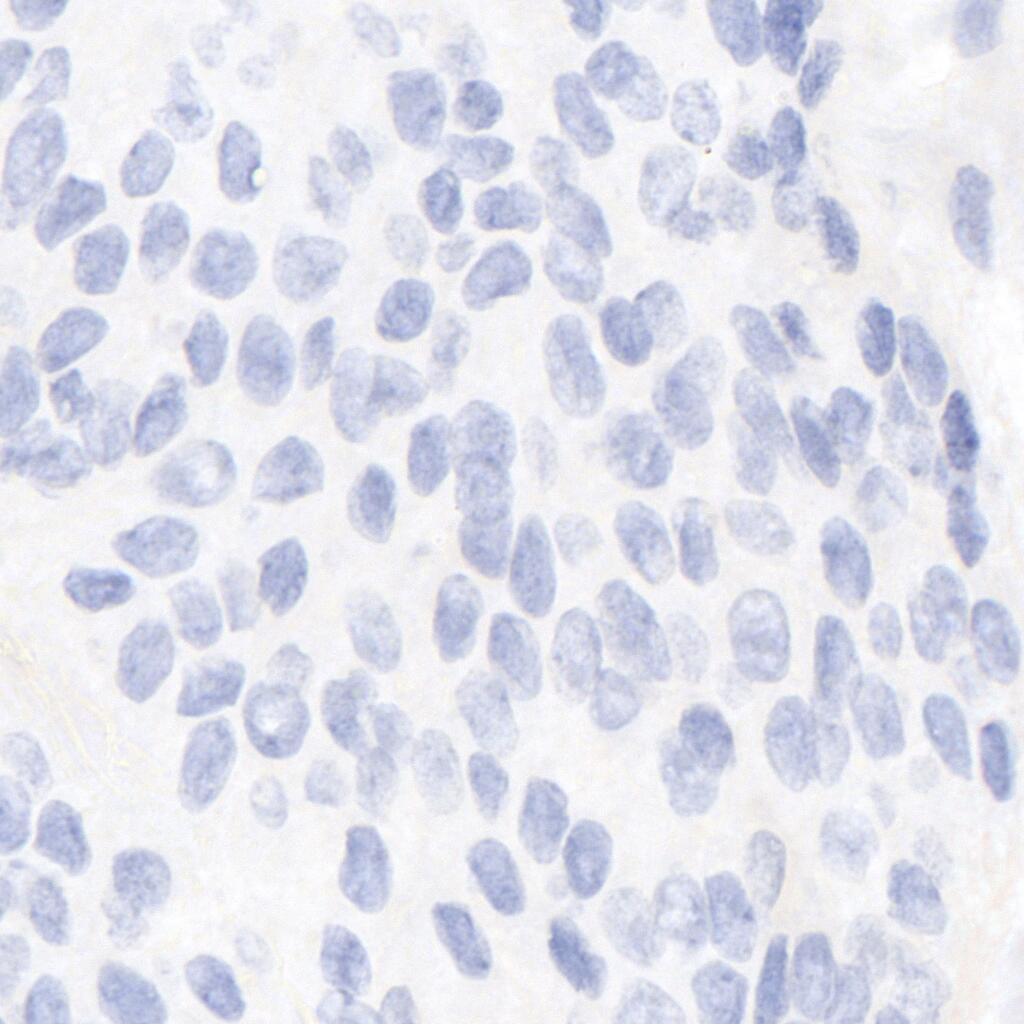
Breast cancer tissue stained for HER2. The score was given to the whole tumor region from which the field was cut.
Region's HER2 IHC score: 0
Interpretation: negative